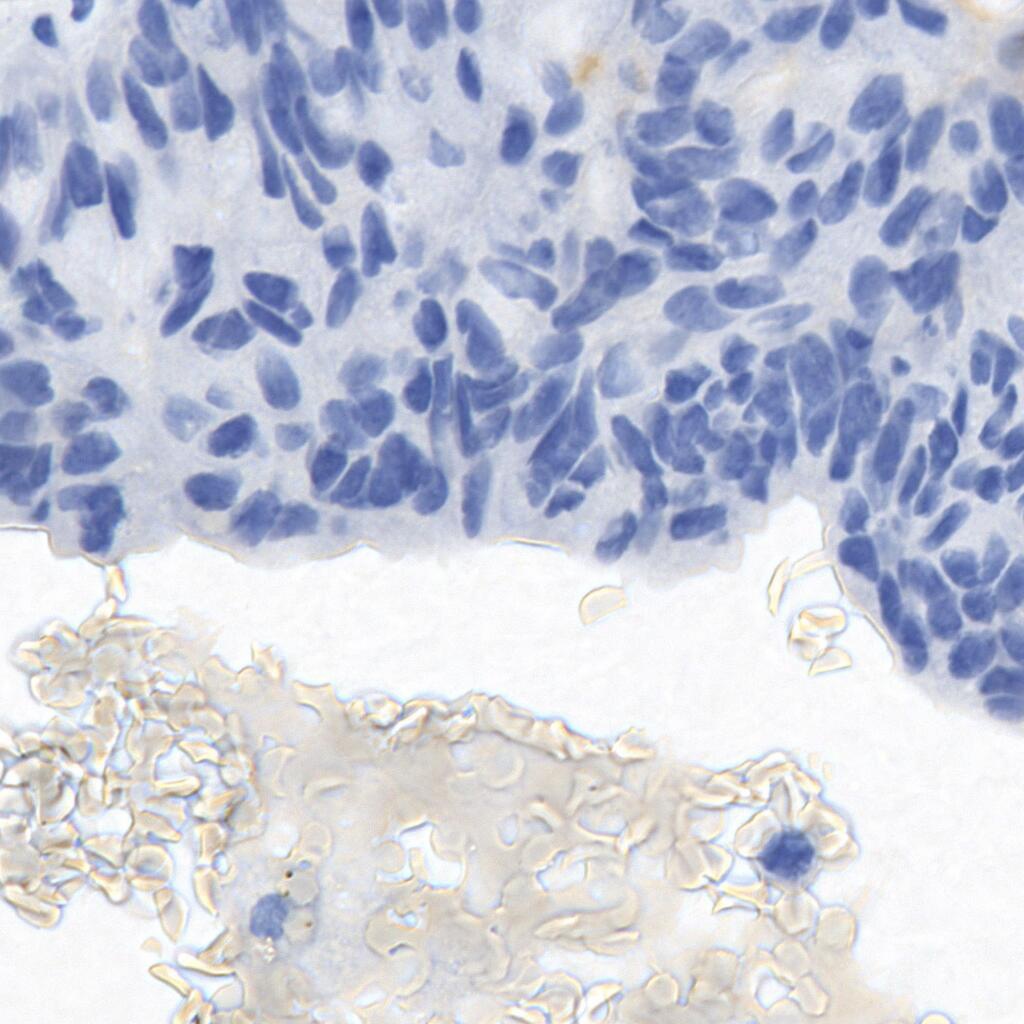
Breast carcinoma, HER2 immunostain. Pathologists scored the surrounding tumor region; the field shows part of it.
IHC score of the tumor region: 0
Interpretation: negative